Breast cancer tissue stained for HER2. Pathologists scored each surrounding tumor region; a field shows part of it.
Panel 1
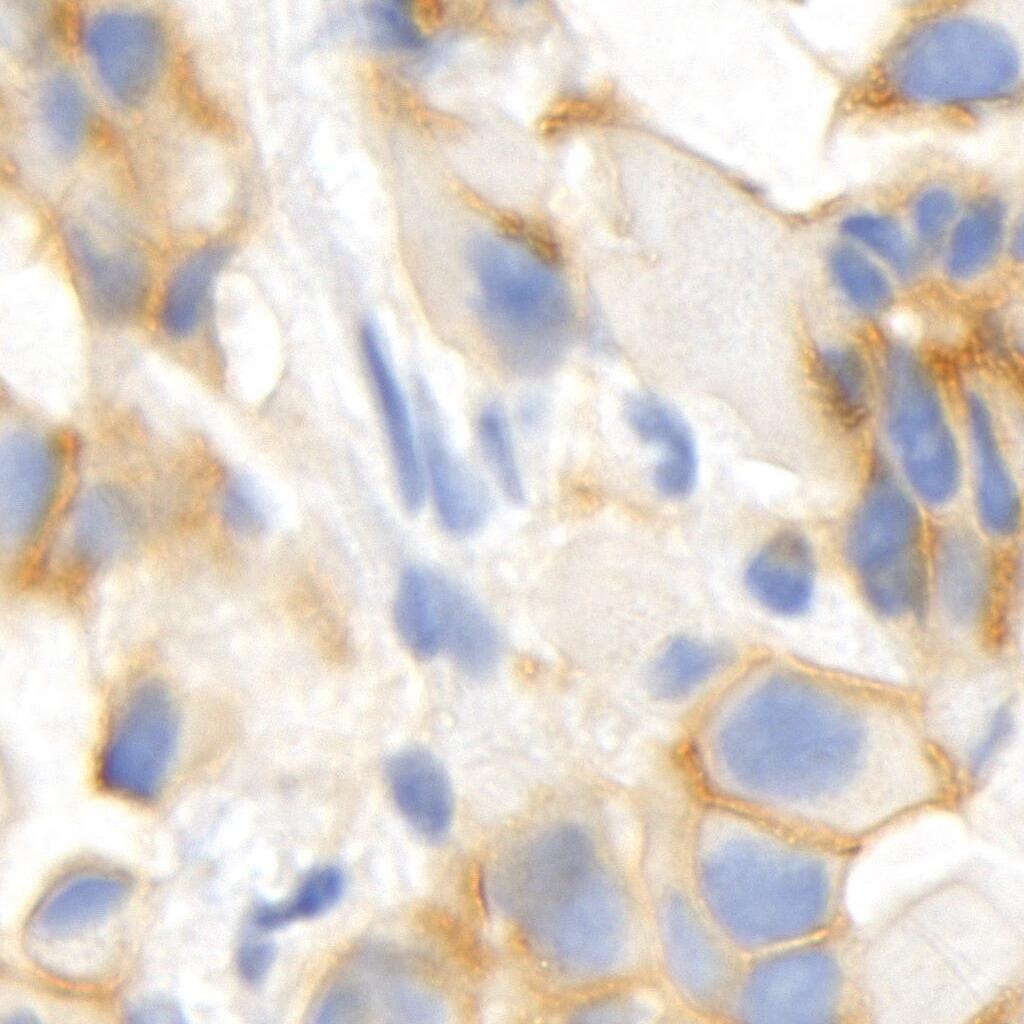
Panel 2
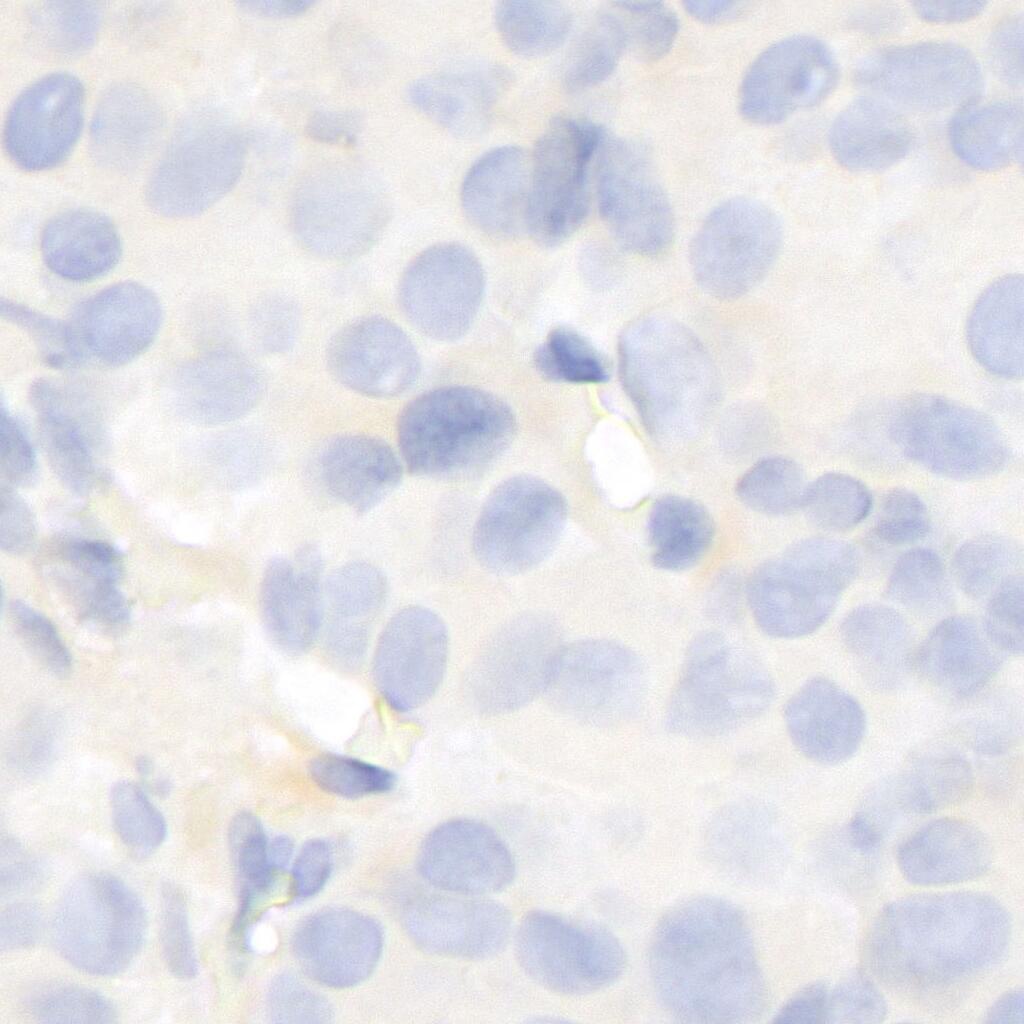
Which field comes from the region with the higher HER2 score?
The region of Panel 1 (2+) scores higher than the region of Panel 2 (0).
Panel 1: equivocal.
Panel 2: negative.